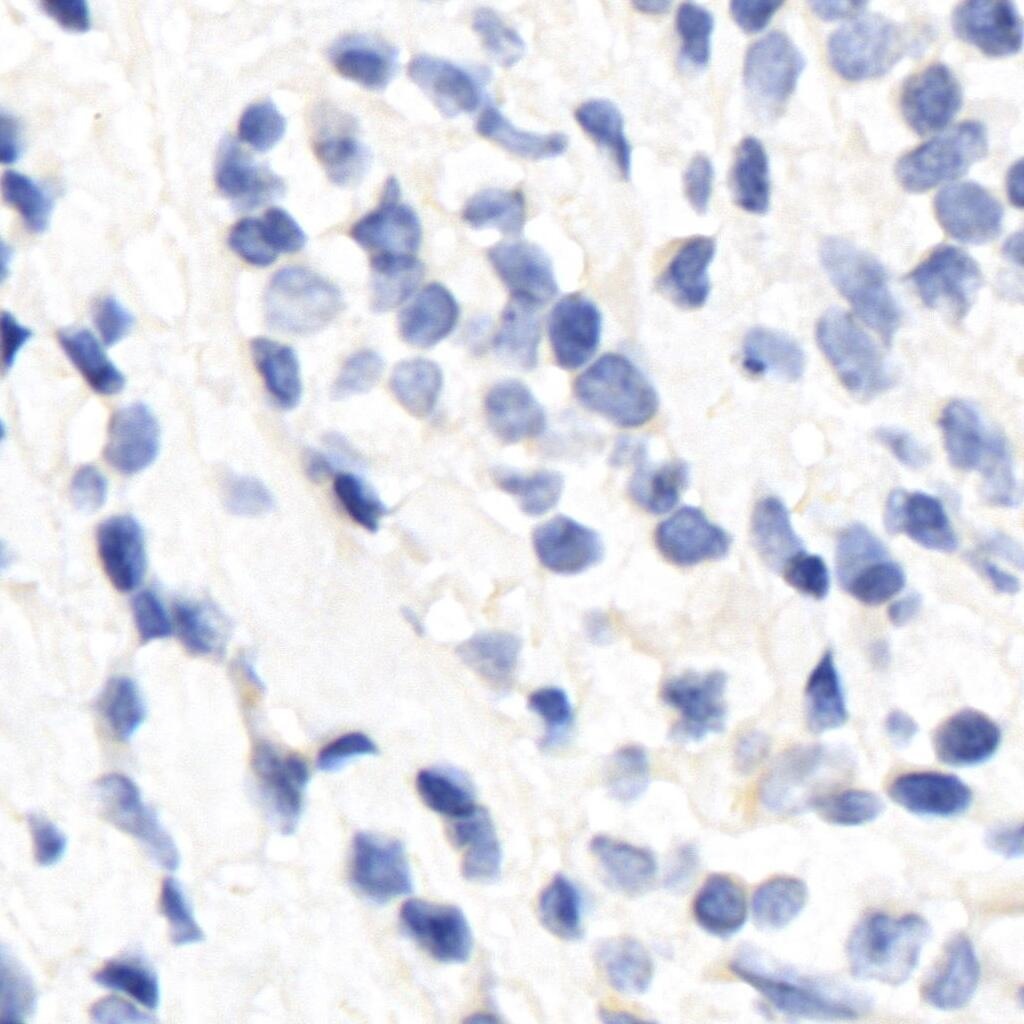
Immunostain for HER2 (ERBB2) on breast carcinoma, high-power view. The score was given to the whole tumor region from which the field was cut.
The region is negative for HER2 by immunohistochemistry (score 0).